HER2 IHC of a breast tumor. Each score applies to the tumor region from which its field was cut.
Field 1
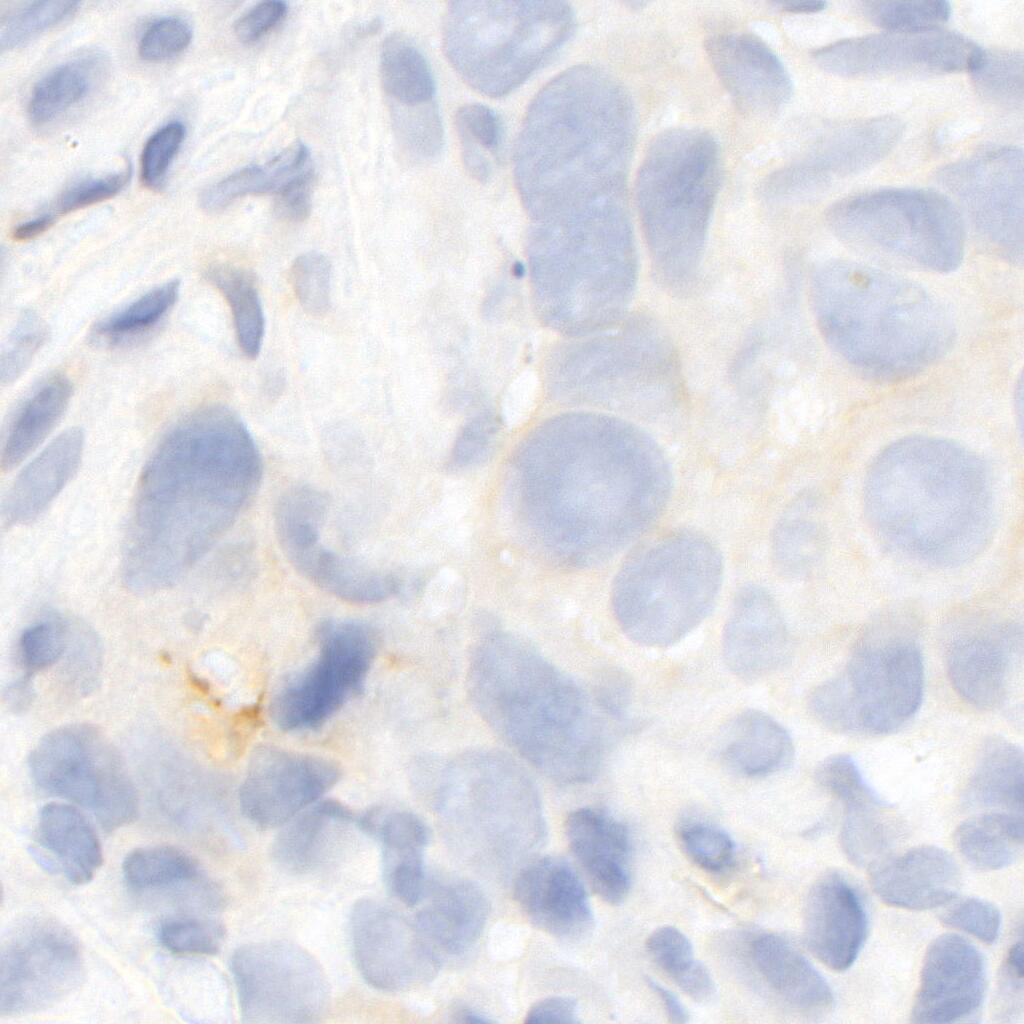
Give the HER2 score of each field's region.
Region's HER2 IHC score: 0, negative. A patient's HER2 score is read over the whole tumor, not one field.
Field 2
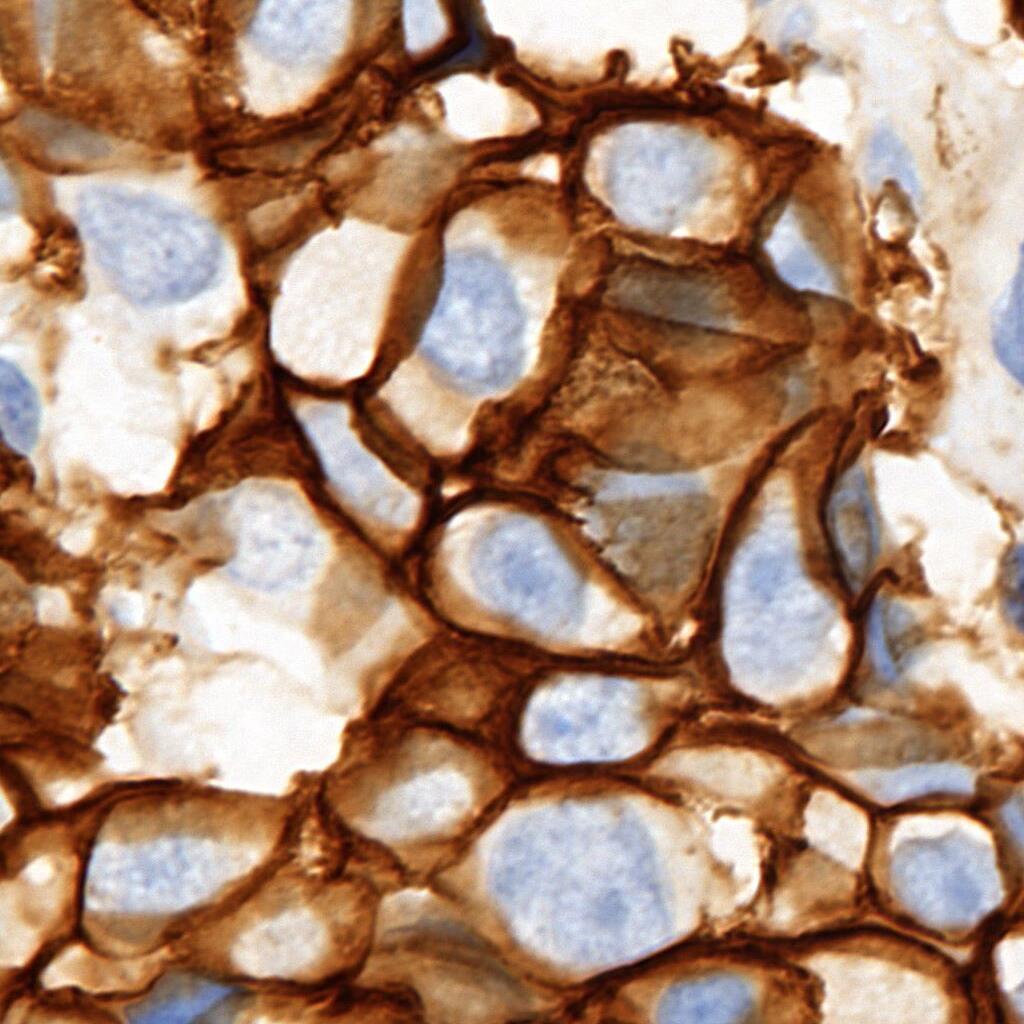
The region scores 3+, which is positive.